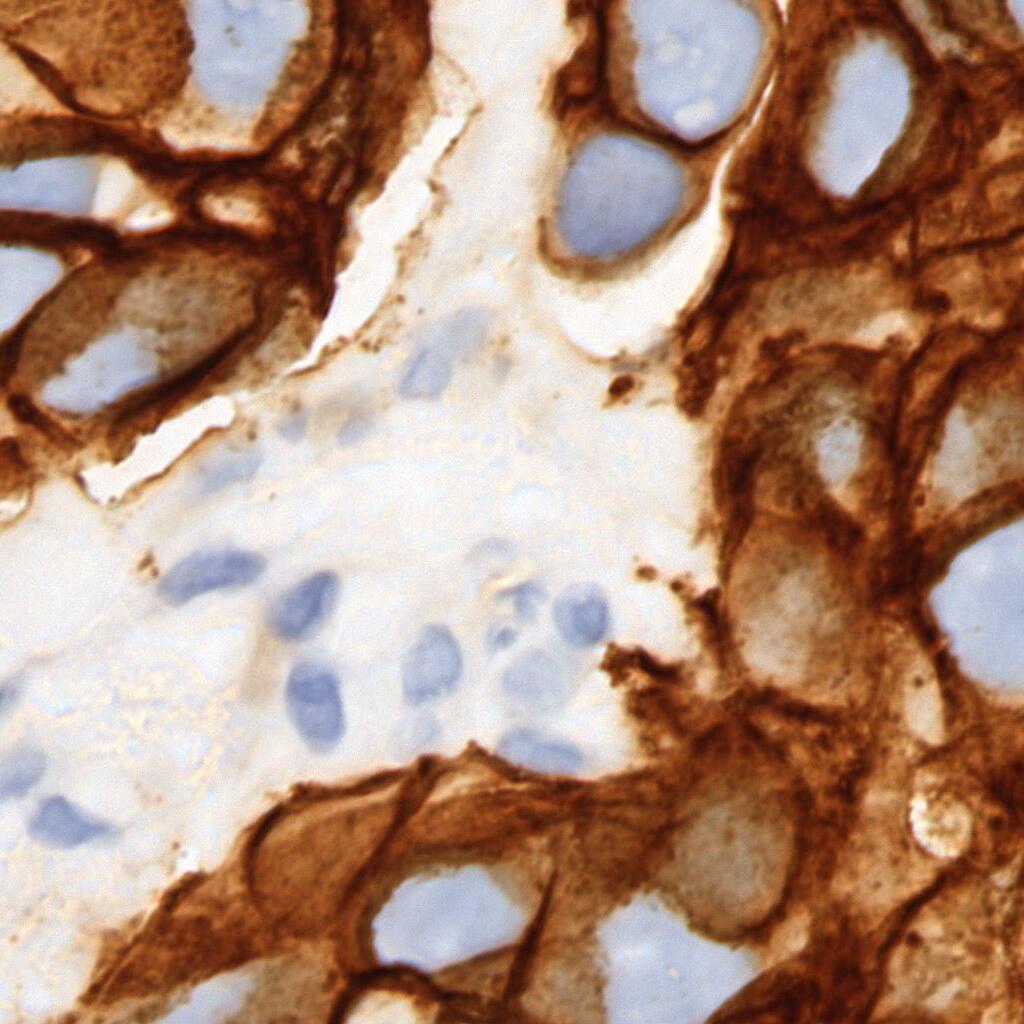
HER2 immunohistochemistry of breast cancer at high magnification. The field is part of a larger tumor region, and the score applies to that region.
HER2 score of the region: 3+, positive. This score means strong, complete circumferential membrane staining in more than 10% of tumor cells.